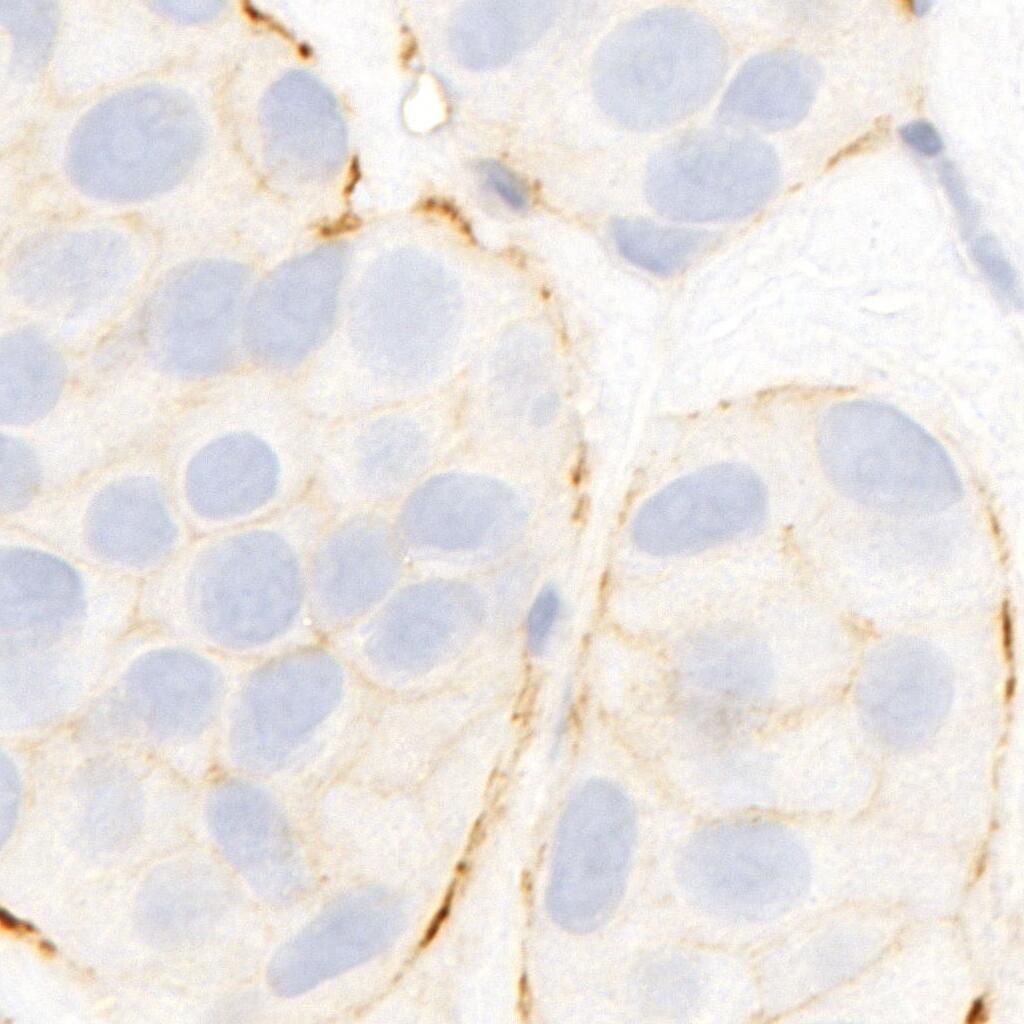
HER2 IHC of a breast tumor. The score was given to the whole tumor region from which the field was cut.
HER2 score of the region: 1+ (negative).